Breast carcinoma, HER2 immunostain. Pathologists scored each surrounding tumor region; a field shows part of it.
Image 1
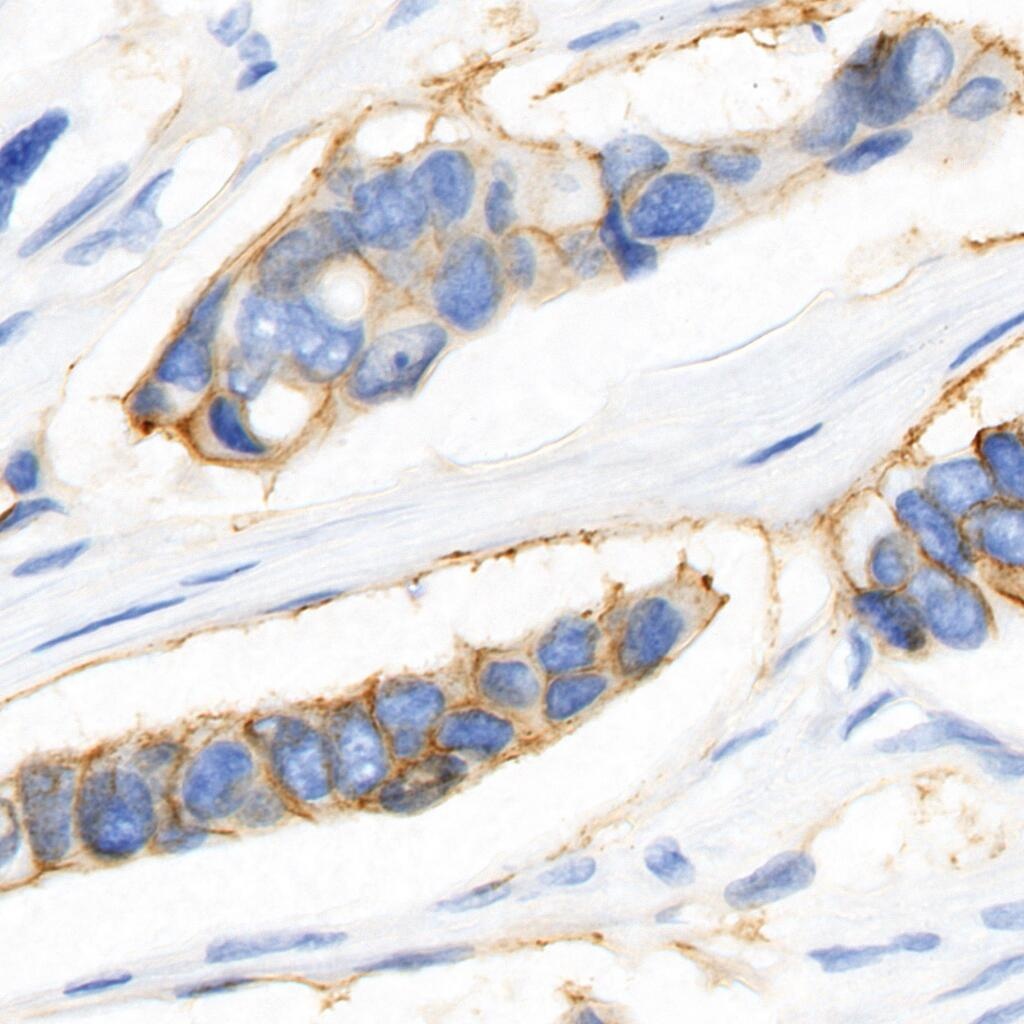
IHC score of the tumor region: 2+
Interpretation: equivocal
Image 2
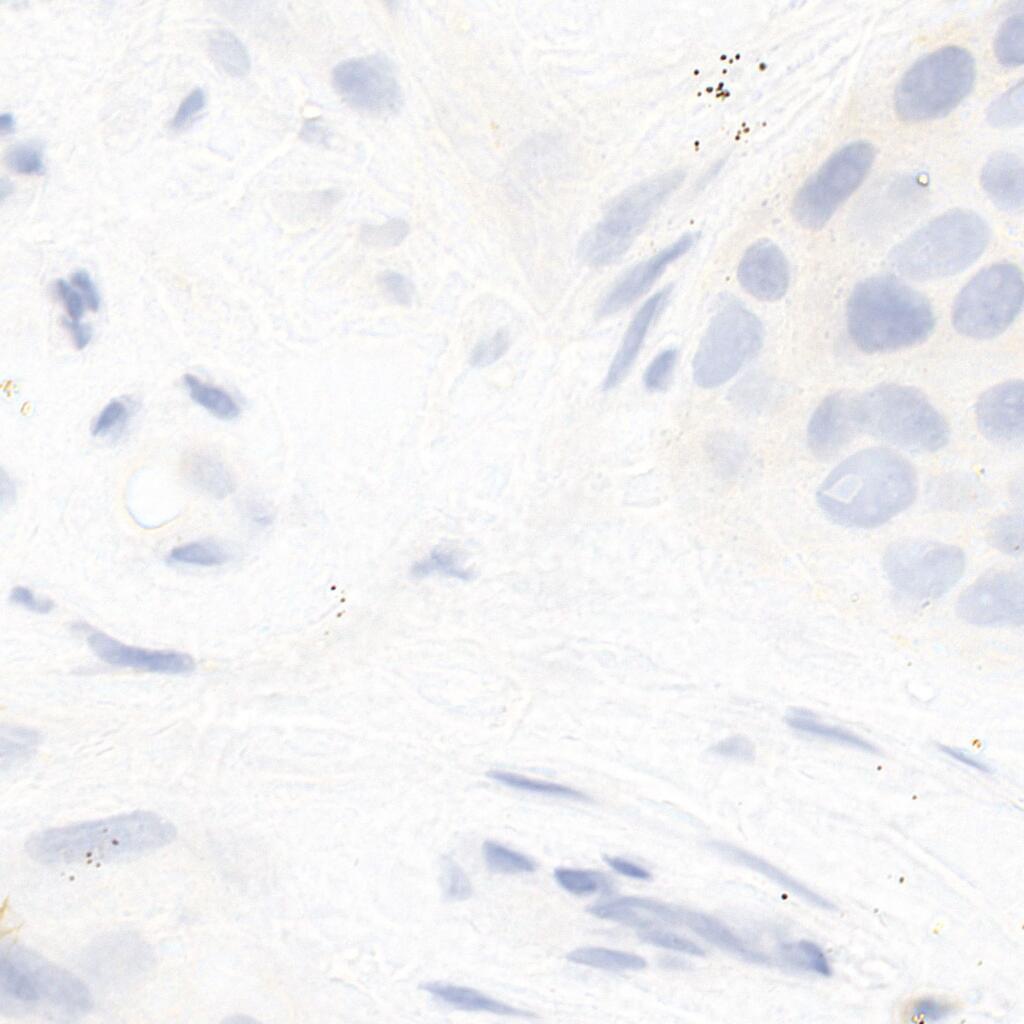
IHC score of the tumor region: 0
Interpretation: negative
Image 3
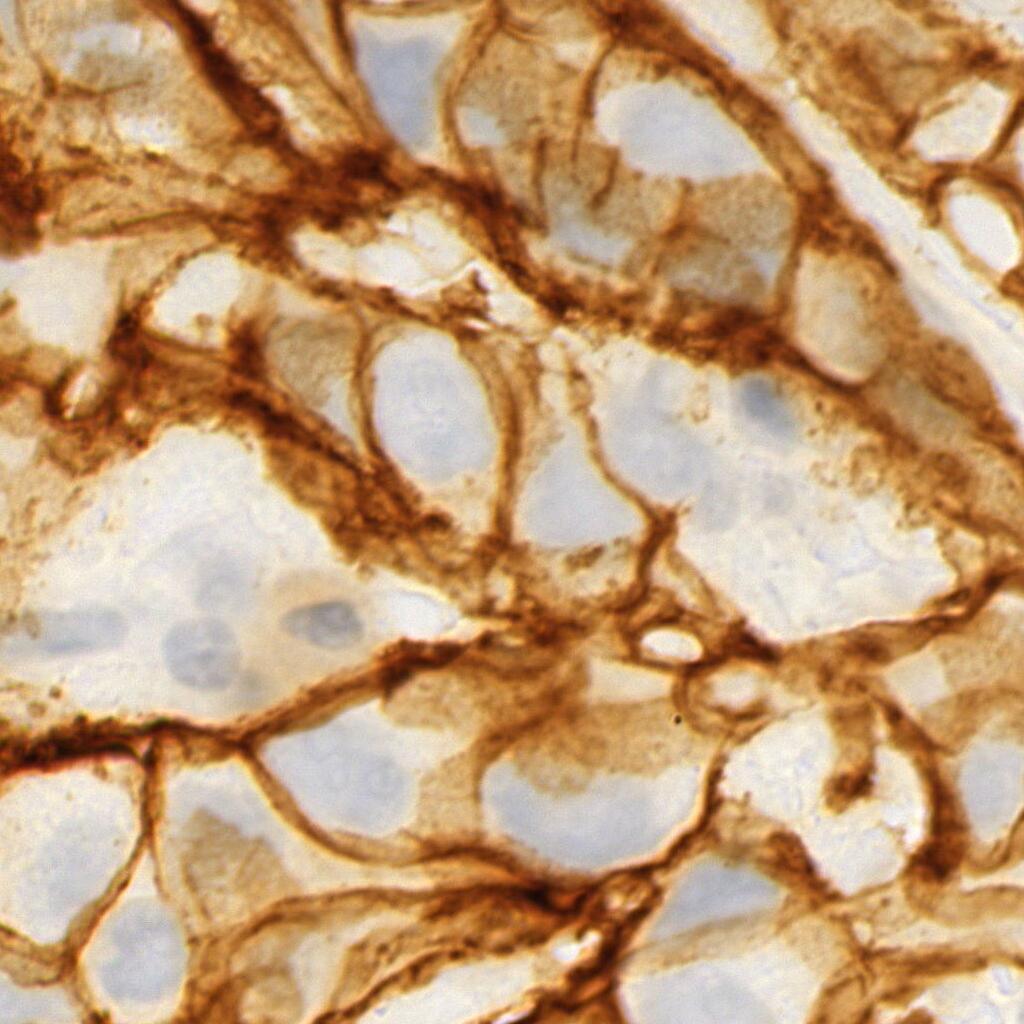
Region's HER2 IHC score: 3+
Interpretation: positive
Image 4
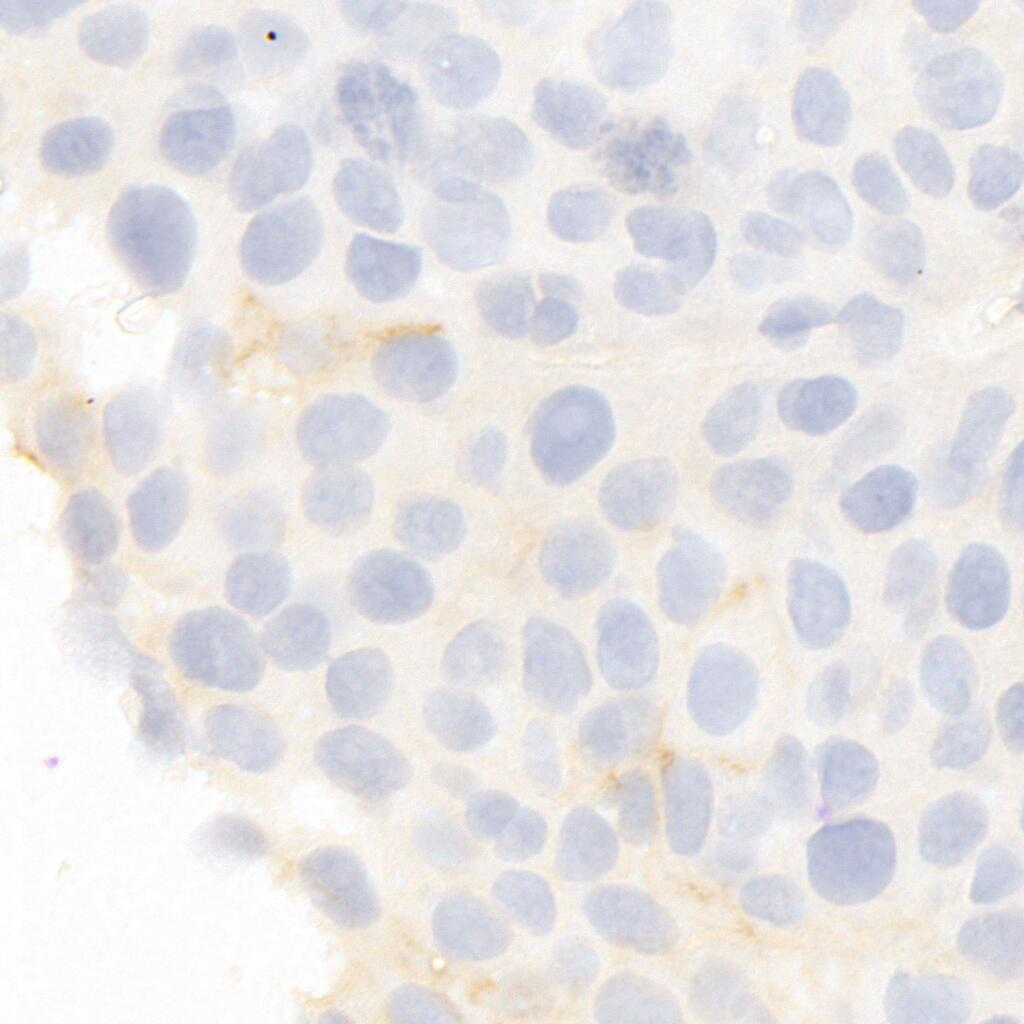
Region's HER2 IHC score: 0
Interpretation: negative